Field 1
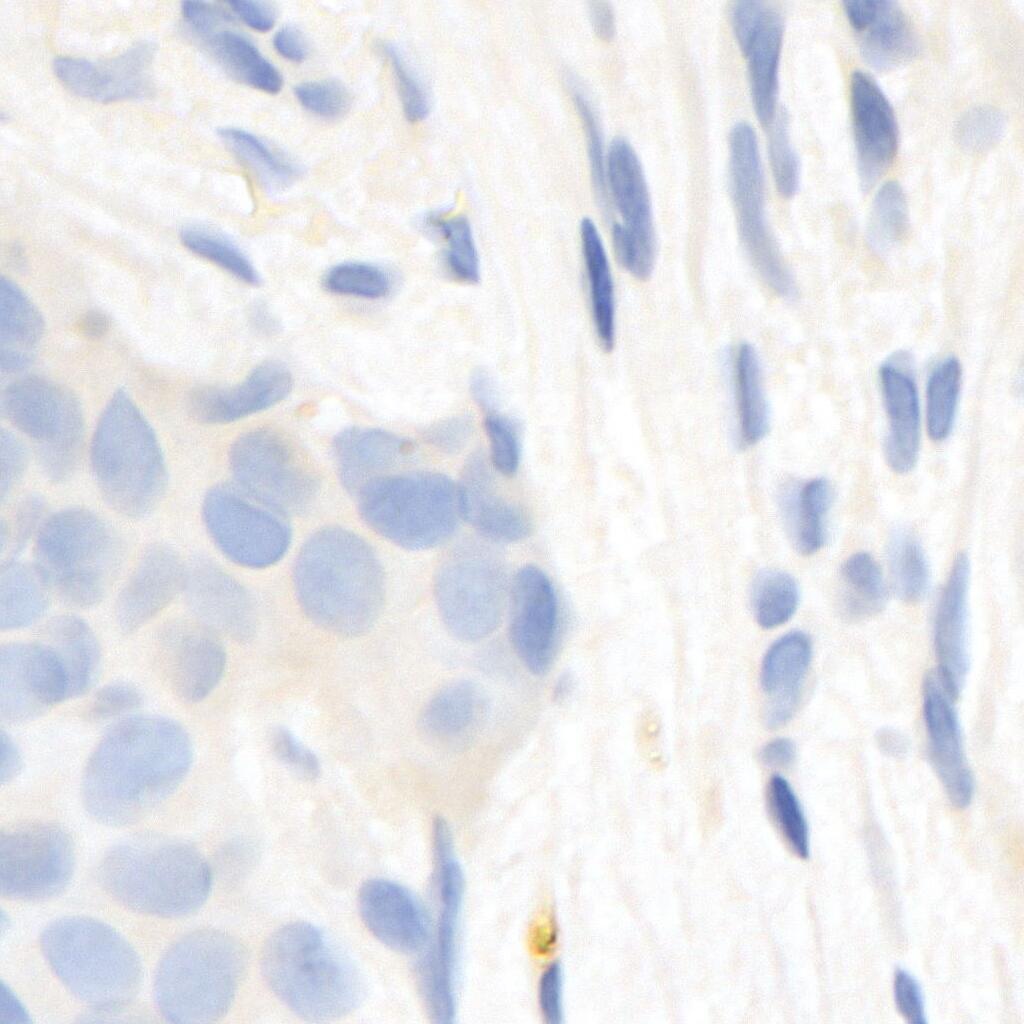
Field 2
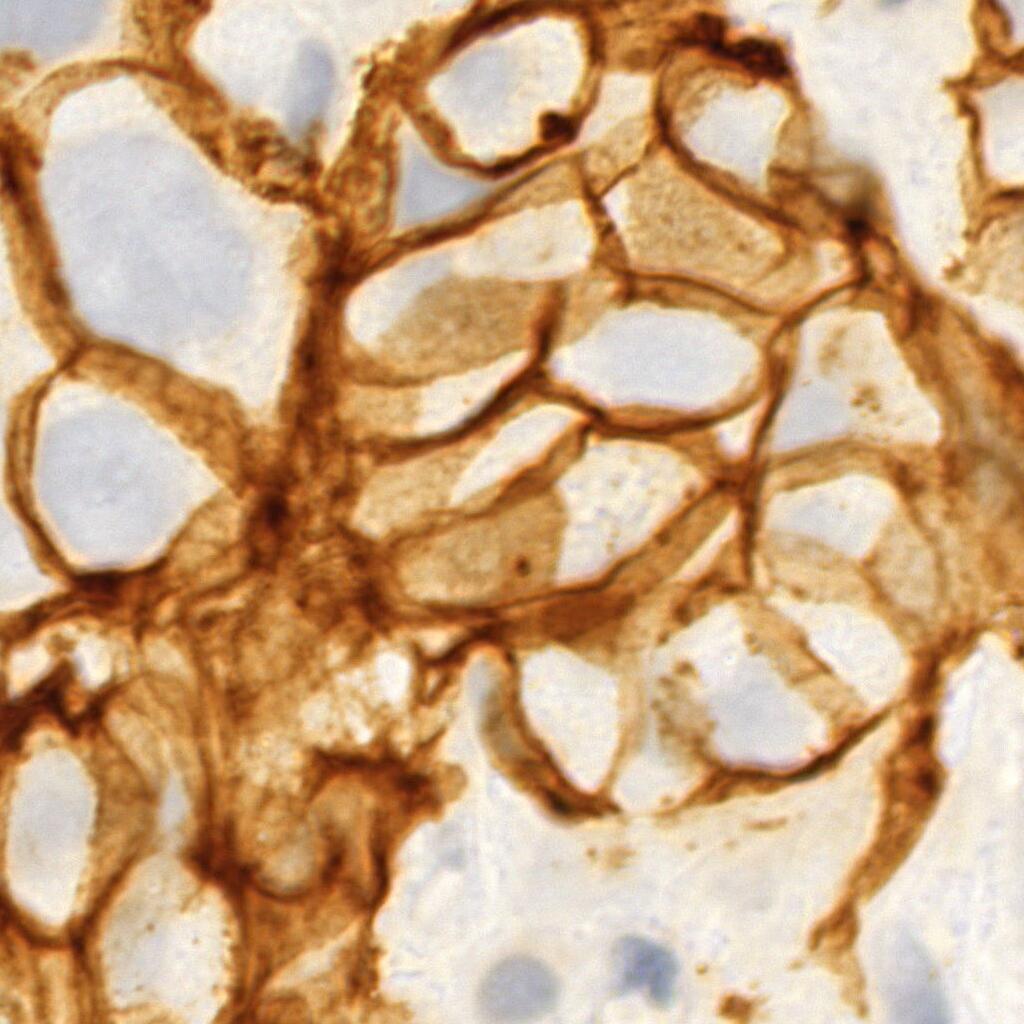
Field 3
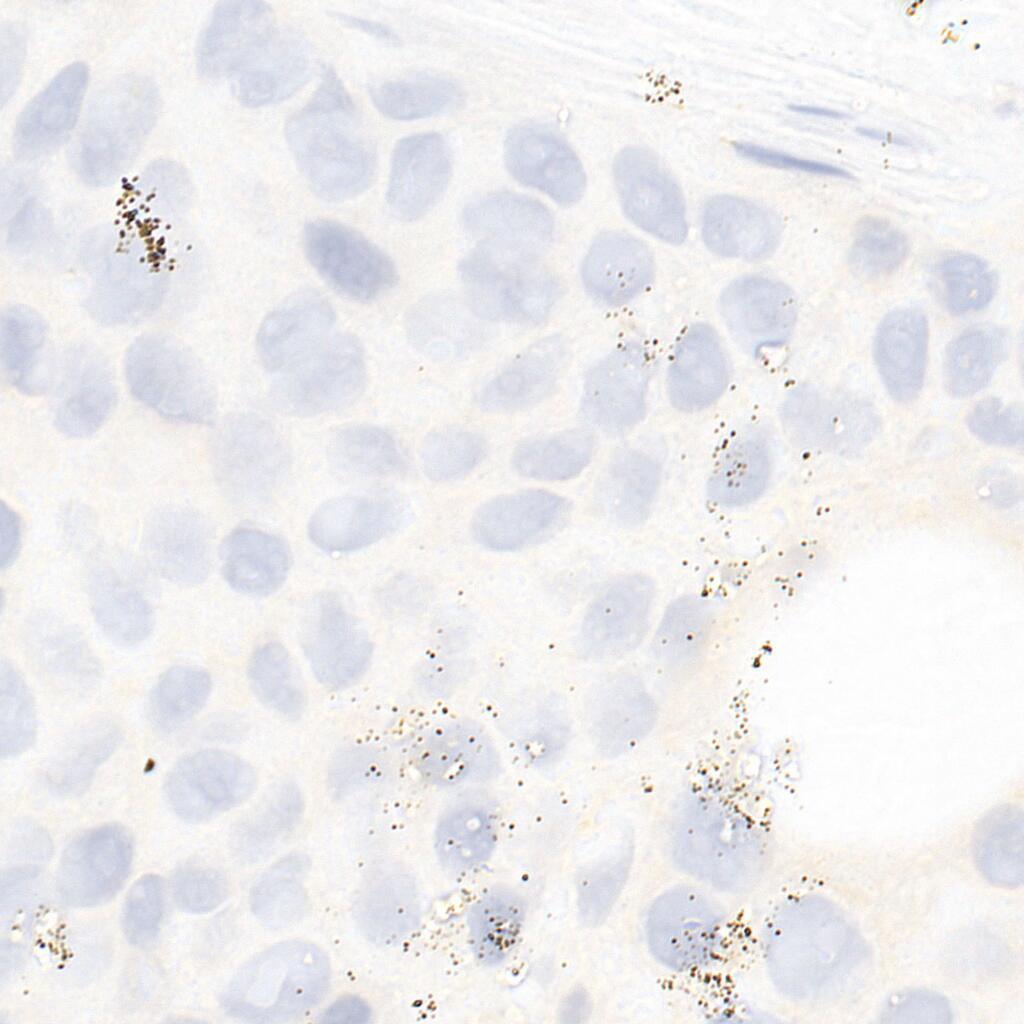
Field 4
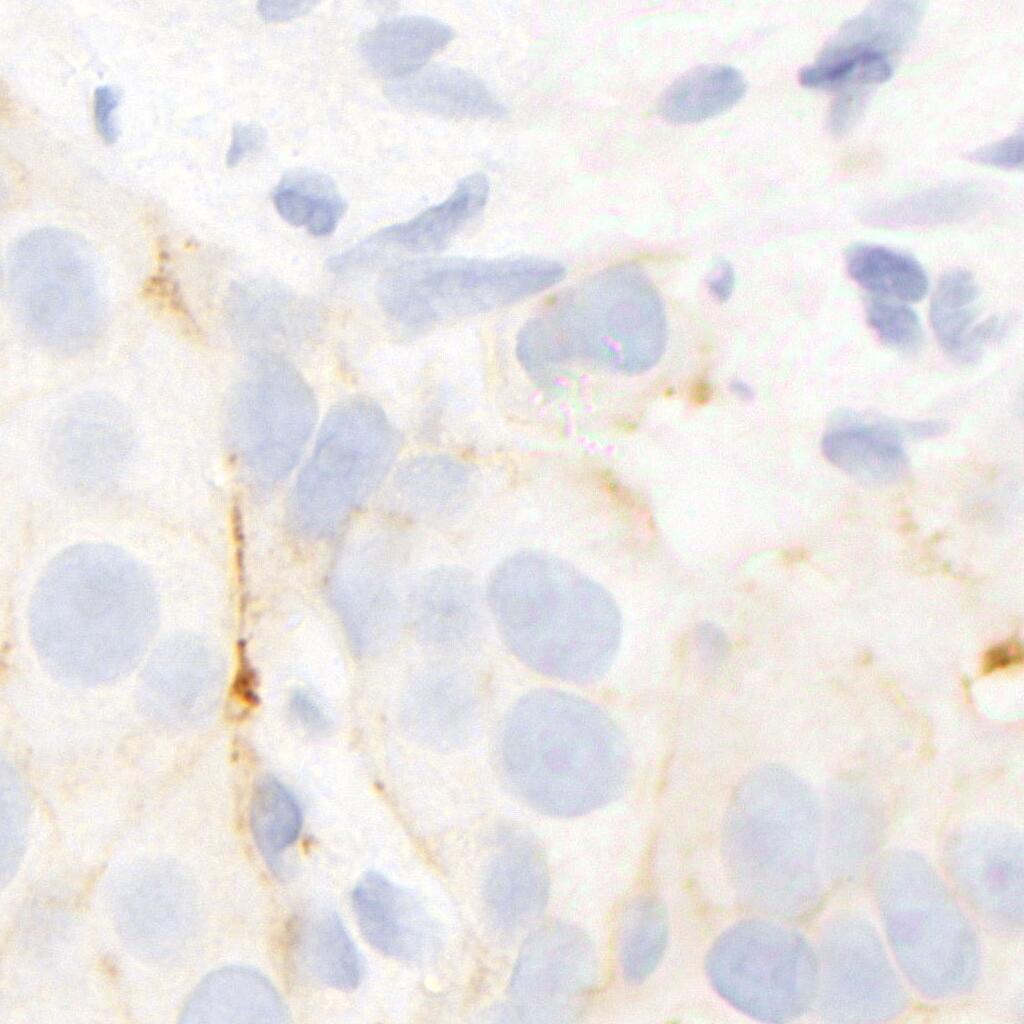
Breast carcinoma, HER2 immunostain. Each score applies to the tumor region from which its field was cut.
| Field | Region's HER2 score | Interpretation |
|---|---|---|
| 1 | 0 | negative |
| 2 | 3+ | positive |
| 3 | 0 | negative |
| 4 | 1+ | negative |